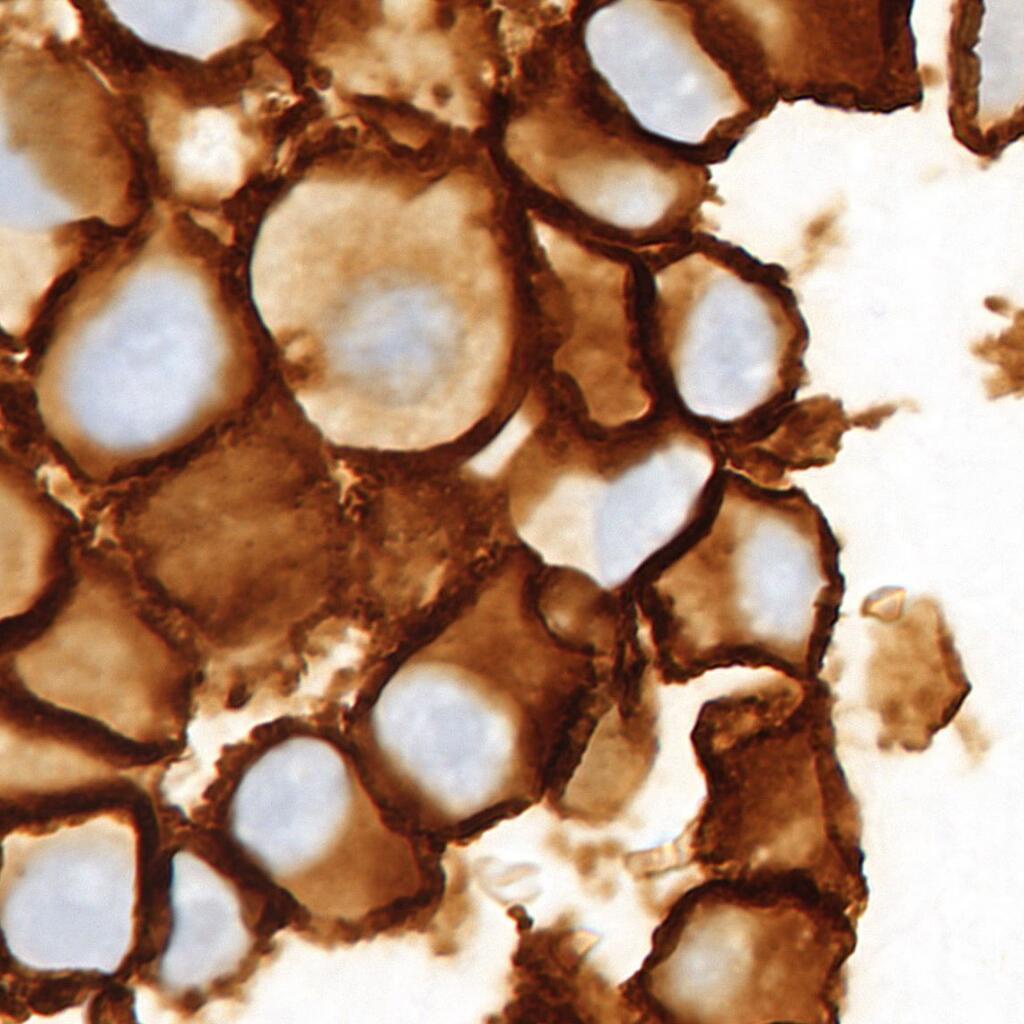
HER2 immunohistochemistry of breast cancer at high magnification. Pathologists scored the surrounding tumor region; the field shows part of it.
IHC score of the tumor region: 3+
Interpretation: positive